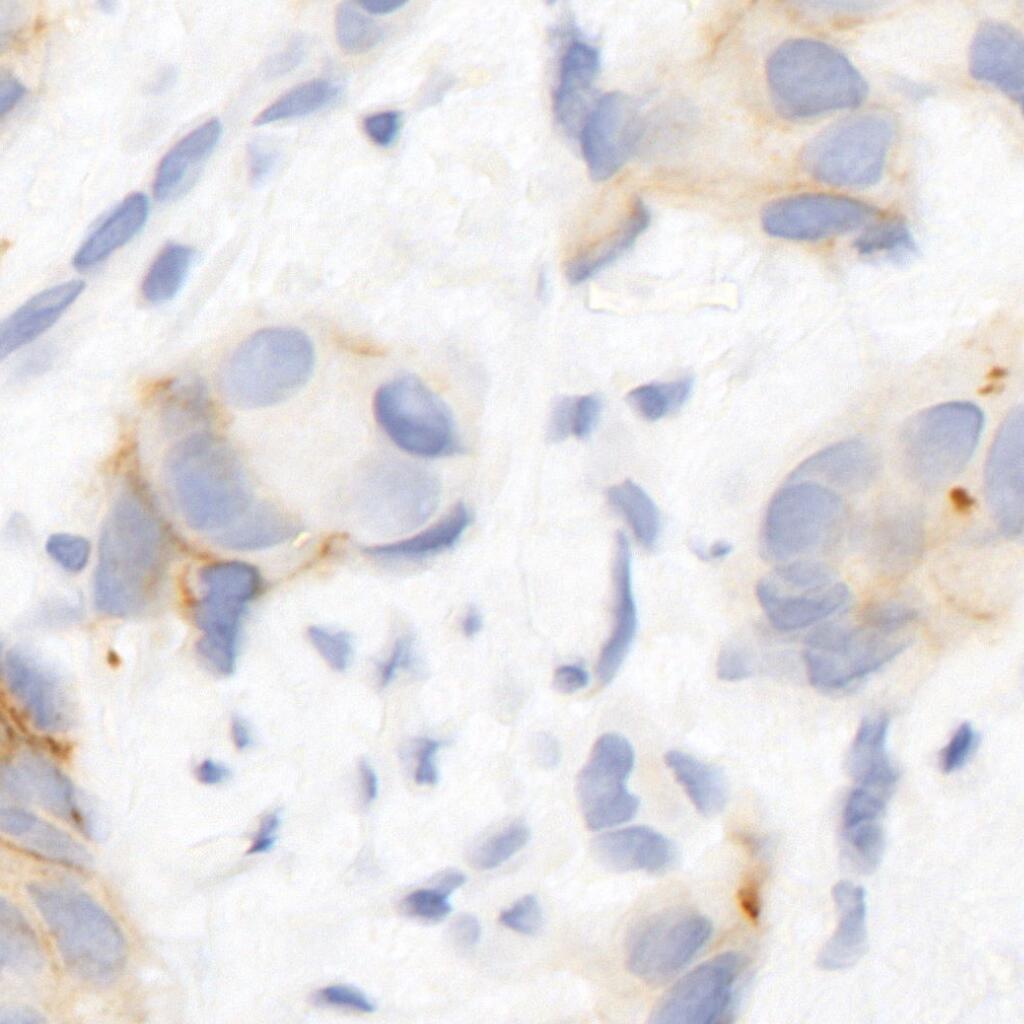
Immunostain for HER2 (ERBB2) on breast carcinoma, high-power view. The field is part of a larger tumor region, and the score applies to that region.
HER2 score of the region: 1+
Interpretation: negative